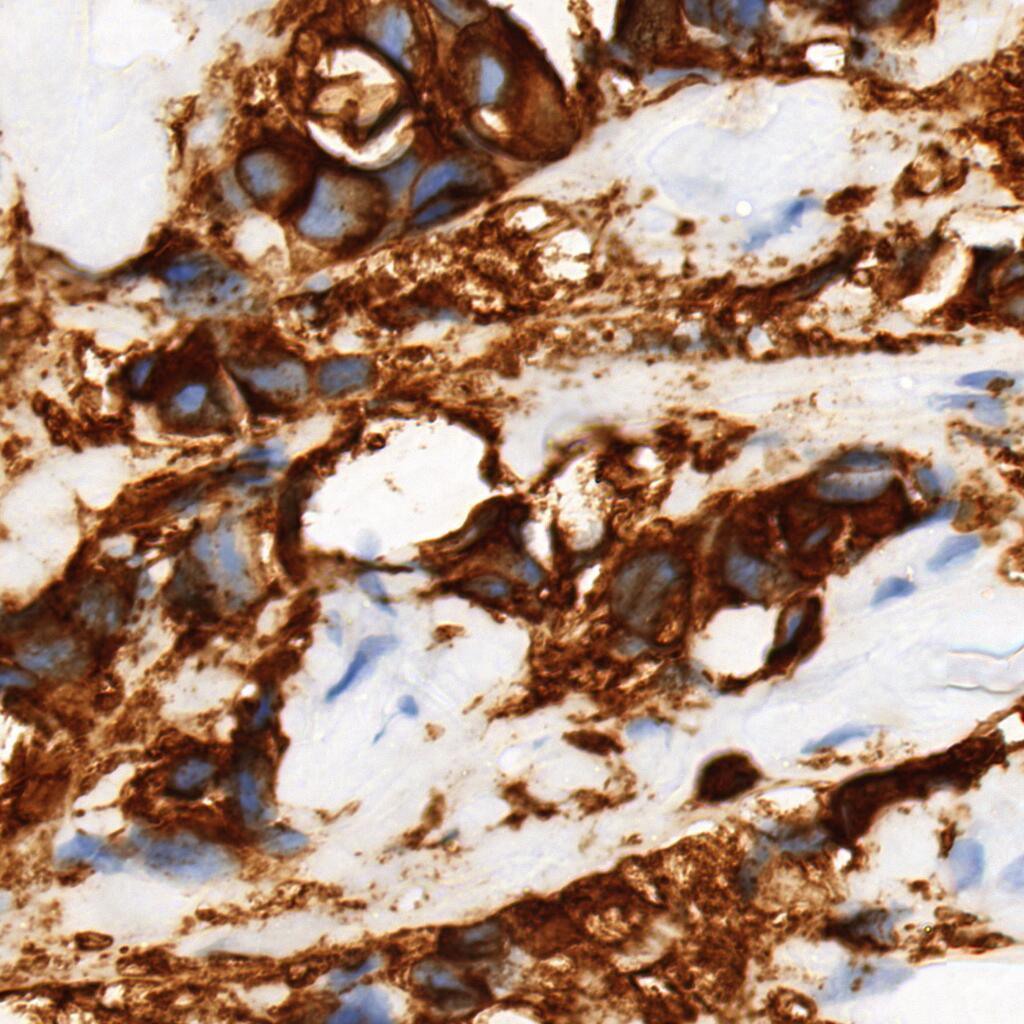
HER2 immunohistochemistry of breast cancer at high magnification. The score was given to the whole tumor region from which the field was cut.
HER2 score of the region: 3+
Interpretation: positive